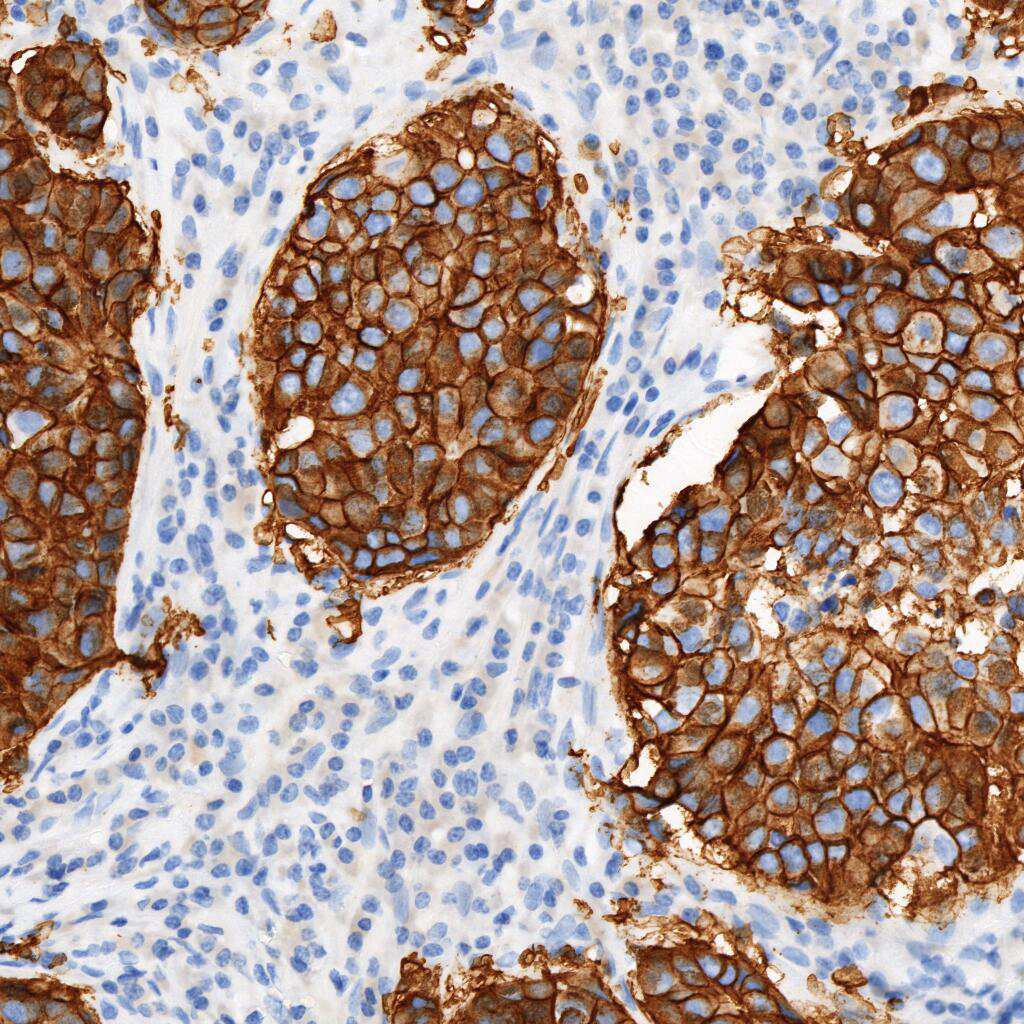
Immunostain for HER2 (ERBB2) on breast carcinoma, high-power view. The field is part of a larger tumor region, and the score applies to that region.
The region scores 3+, a score defined as intense, complete circumferential membrane staining in over 10% of tumor cells. The result is positive.